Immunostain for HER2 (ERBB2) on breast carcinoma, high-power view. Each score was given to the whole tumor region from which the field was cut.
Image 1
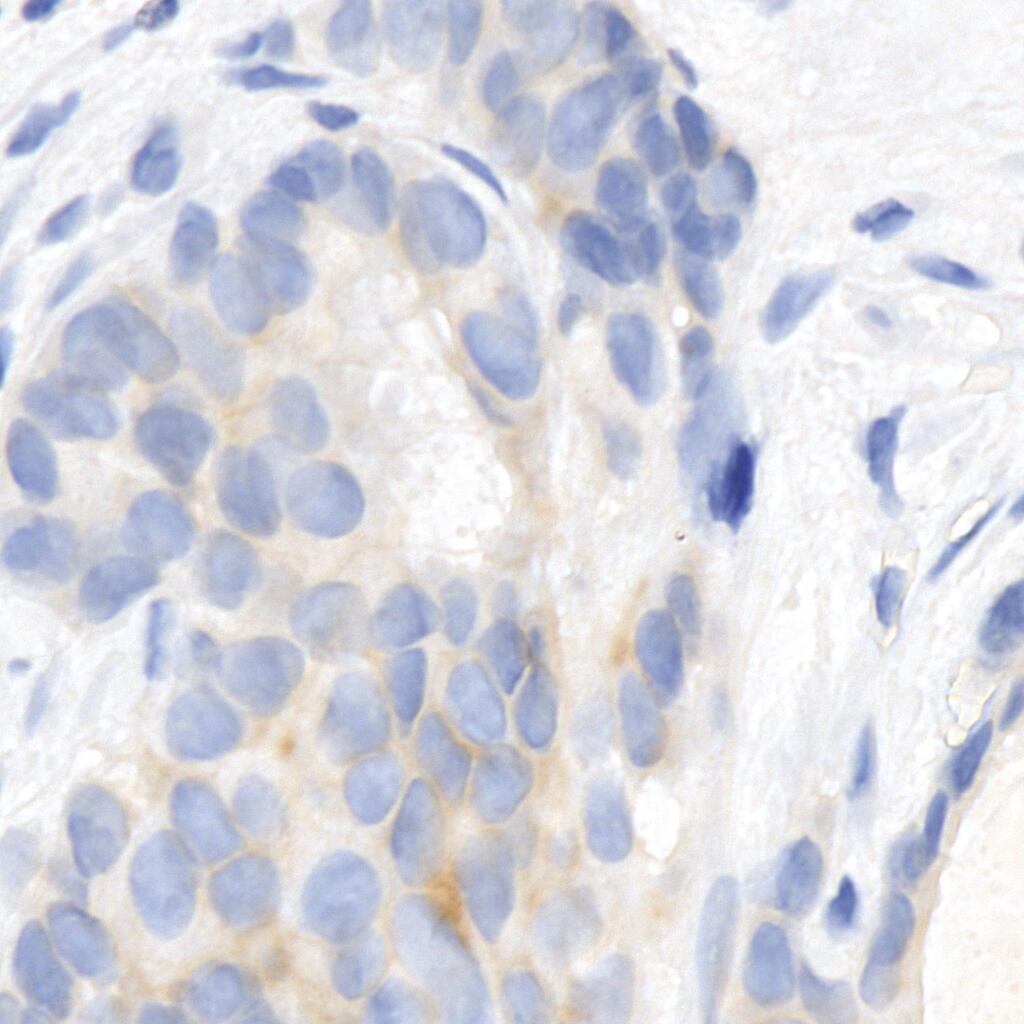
HER2 score of the region: 1+, negative. This score means faint or weak, incomplete membrane staining. One field does not decide a patient's score, which is read over all tumor cells in the specimen.
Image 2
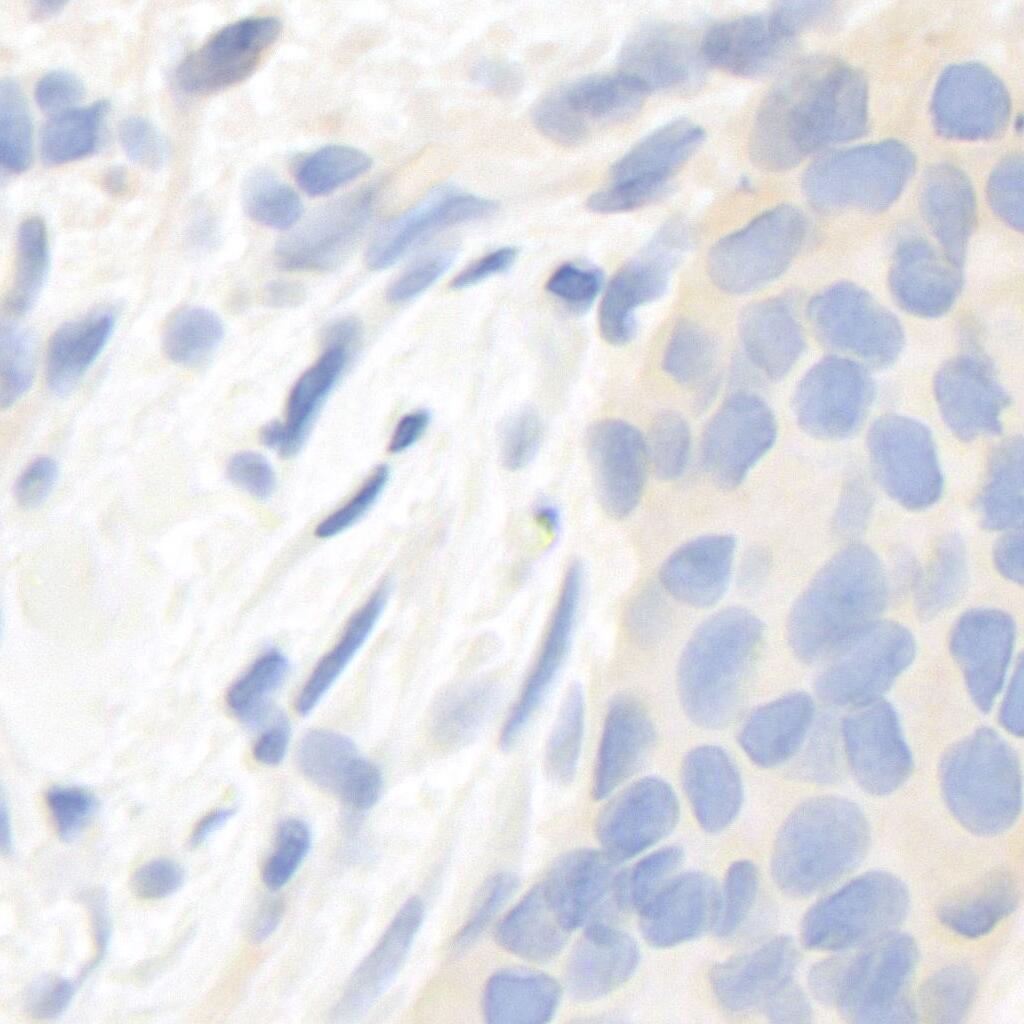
HER2 score of the region: 0, negative.